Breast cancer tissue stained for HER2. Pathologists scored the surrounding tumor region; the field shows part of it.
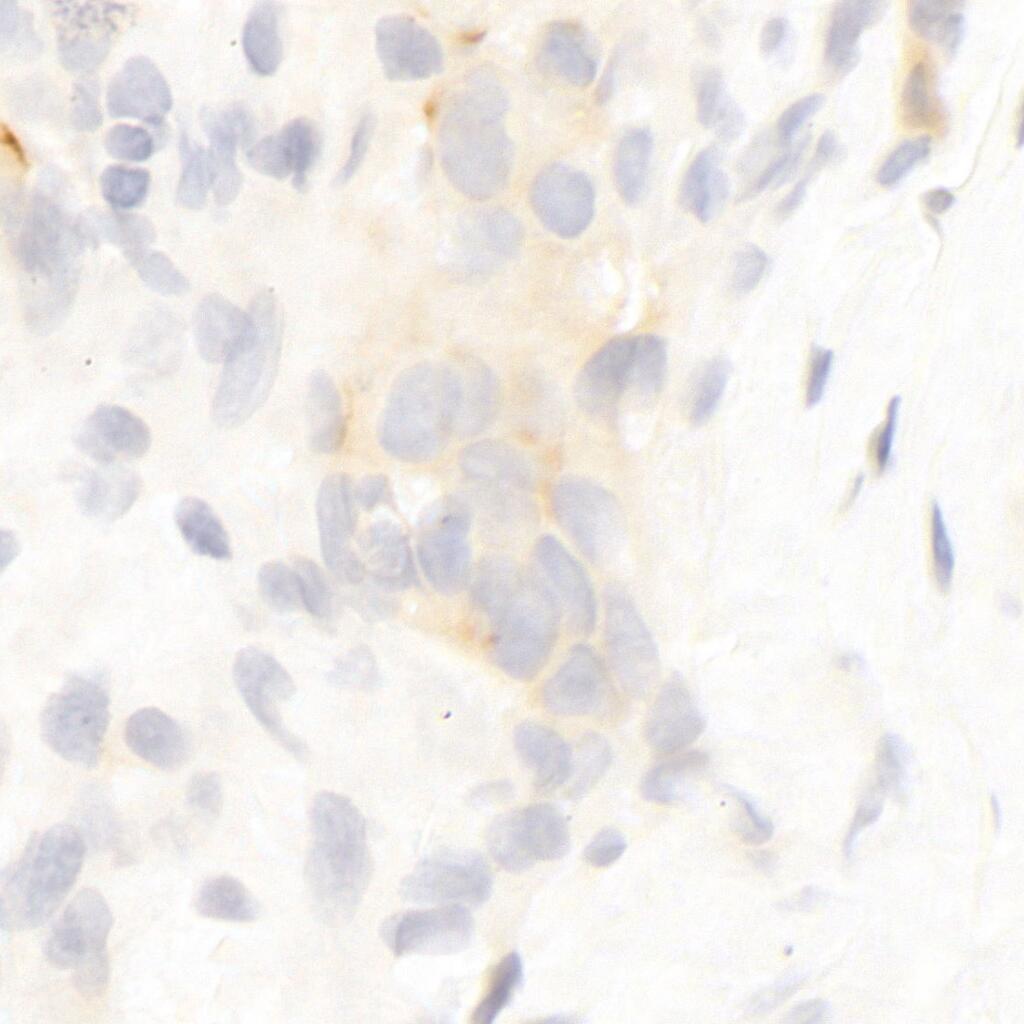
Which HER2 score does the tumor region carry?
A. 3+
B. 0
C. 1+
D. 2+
B. 0